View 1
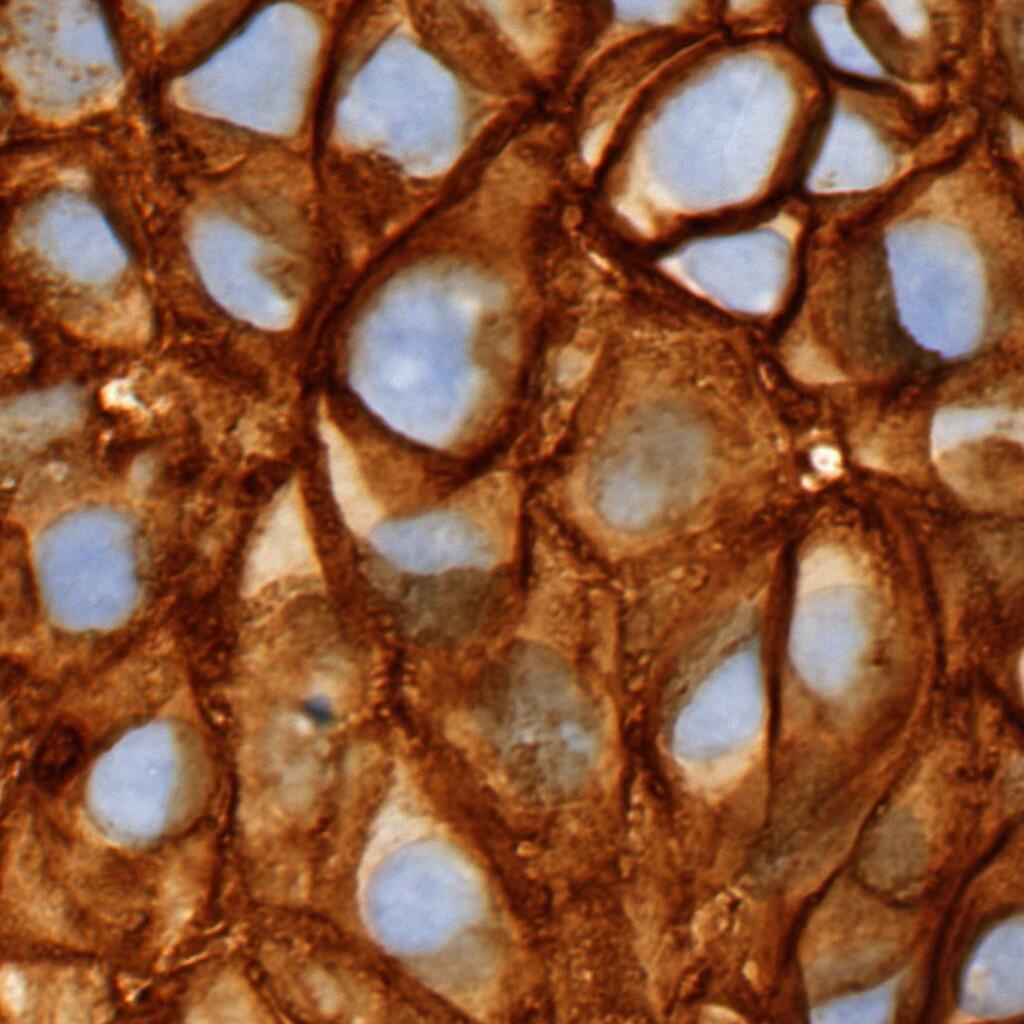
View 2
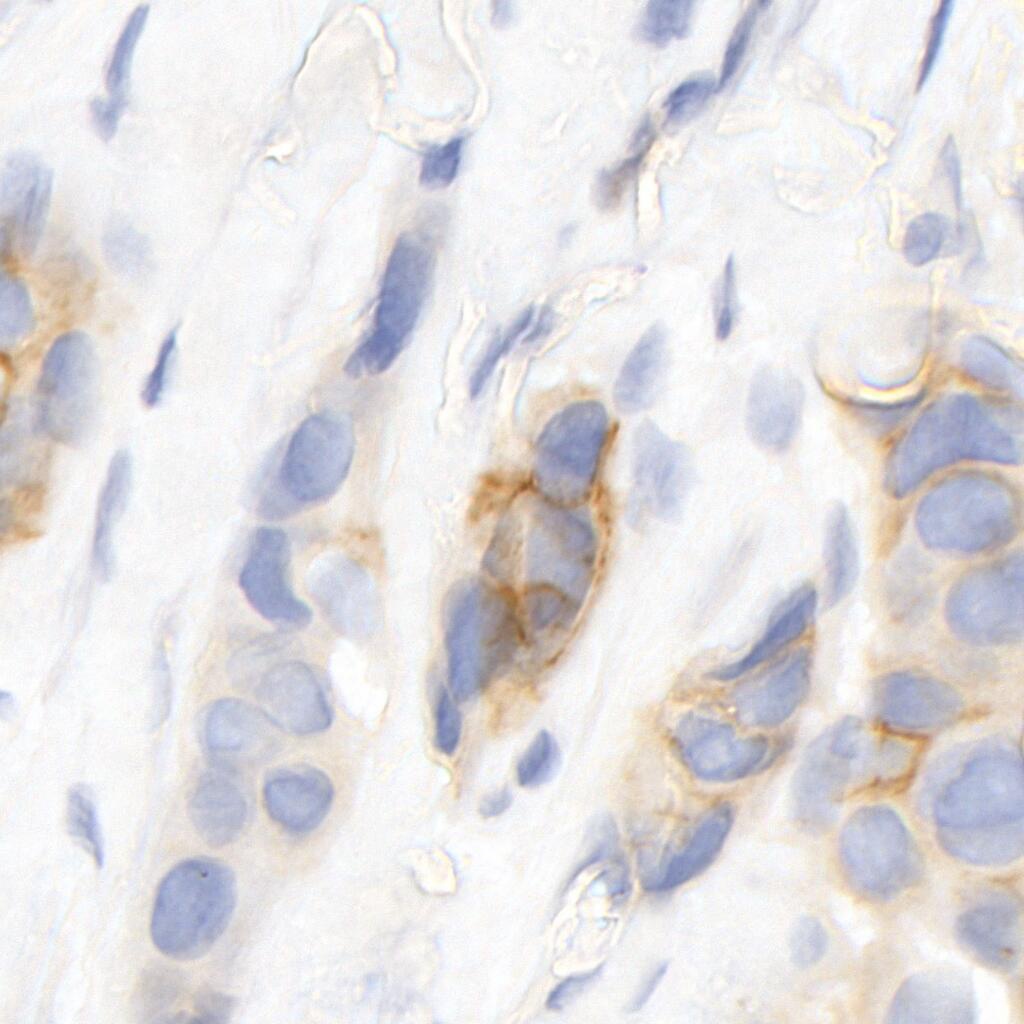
Breast carcinoma, HER2 immunostain.
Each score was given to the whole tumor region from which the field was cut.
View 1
Region's HER2 IHC score: 3+
Interpretation: positive
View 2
HER2 score of the region: 1+
Interpretation: negative